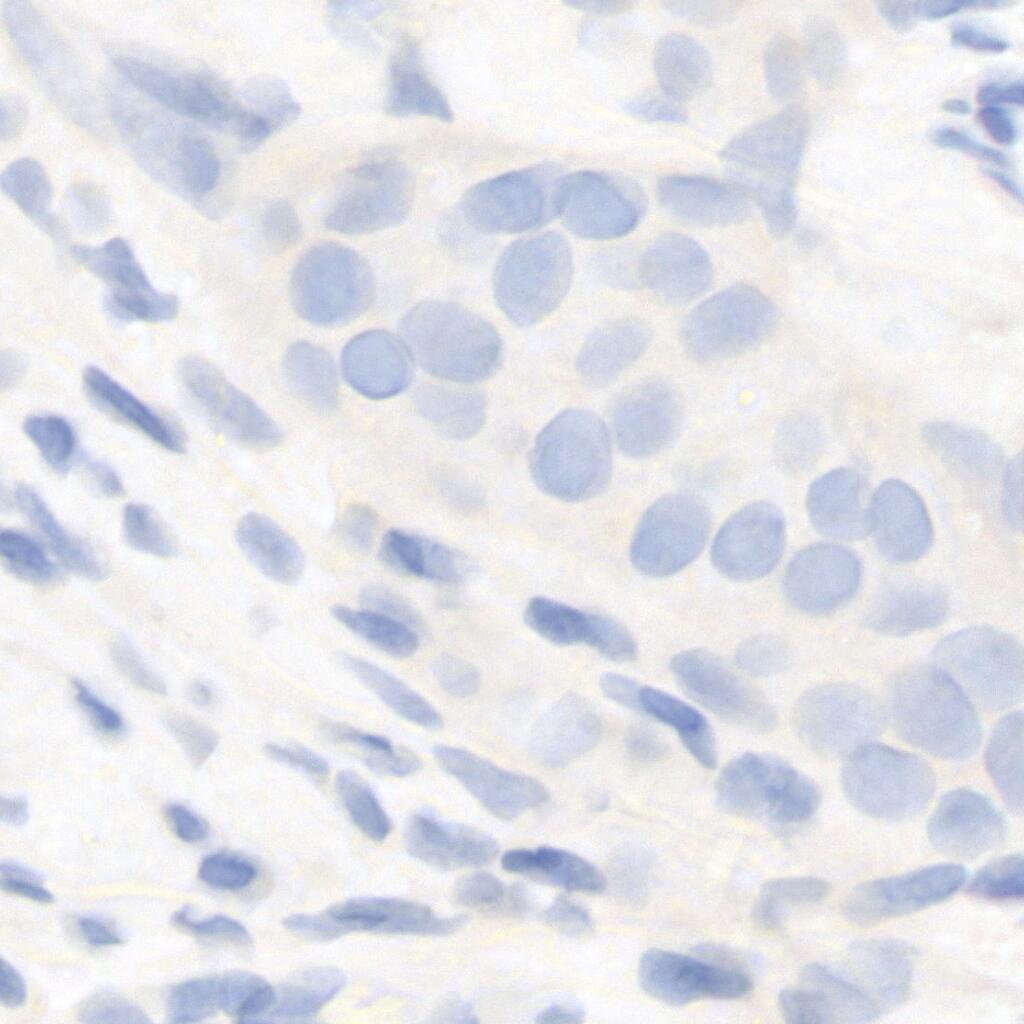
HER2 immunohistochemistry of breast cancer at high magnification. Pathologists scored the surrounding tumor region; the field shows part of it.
The region is negative for HER2 by immunohistochemistry (score 0). A patient's HER2 score is read over the whole tumor, not one field.